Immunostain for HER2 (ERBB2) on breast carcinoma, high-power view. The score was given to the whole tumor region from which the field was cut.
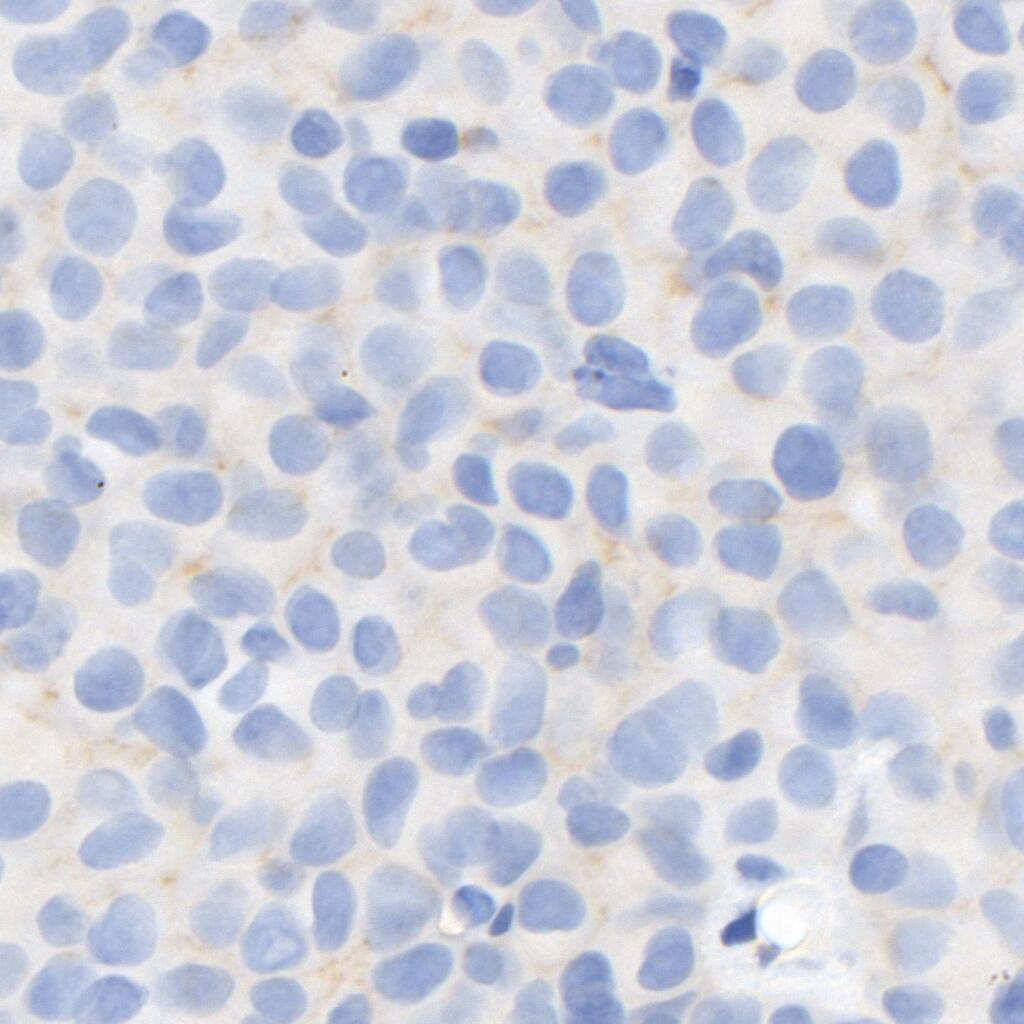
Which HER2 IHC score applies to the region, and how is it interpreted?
The region is negative for HER2 by immunohistochemistry (score 0).